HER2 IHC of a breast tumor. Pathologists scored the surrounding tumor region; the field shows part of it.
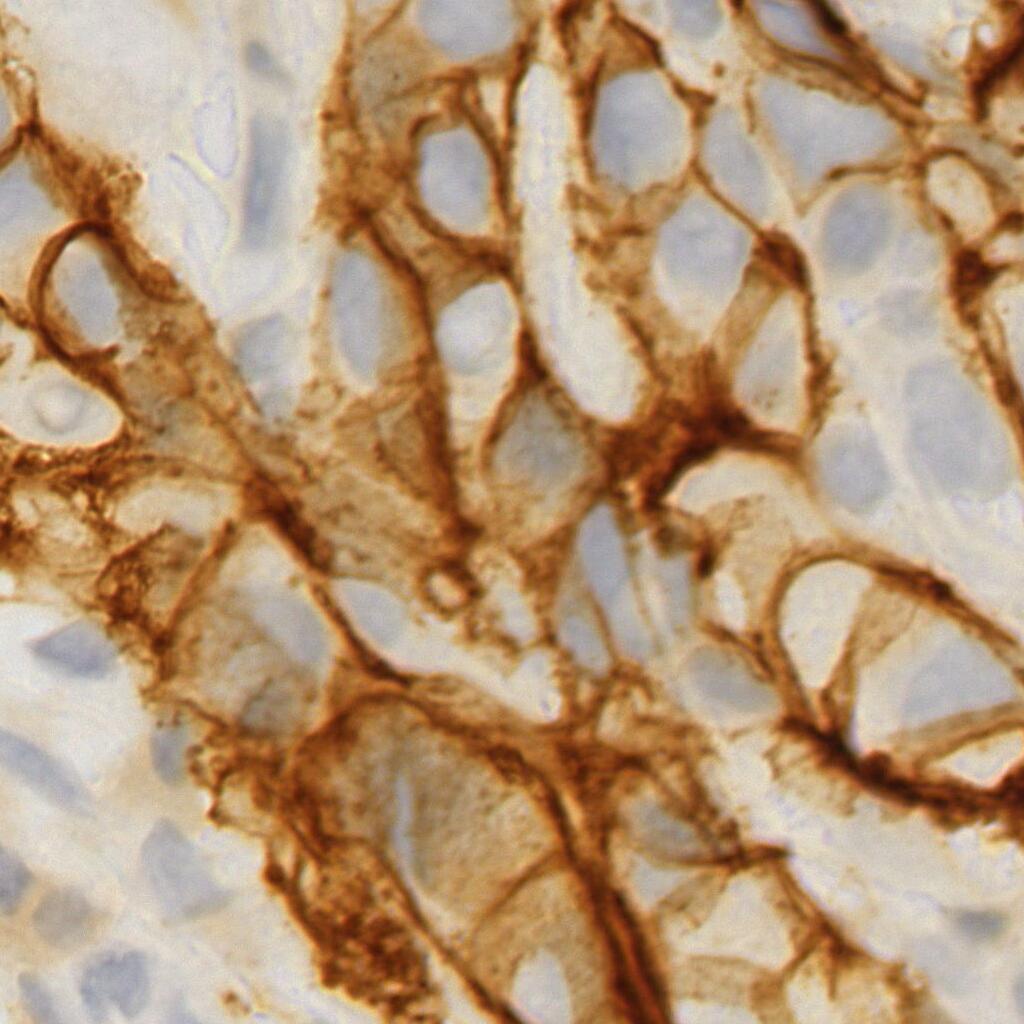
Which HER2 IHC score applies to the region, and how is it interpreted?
Region's HER2 IHC score: 3+ (positive).